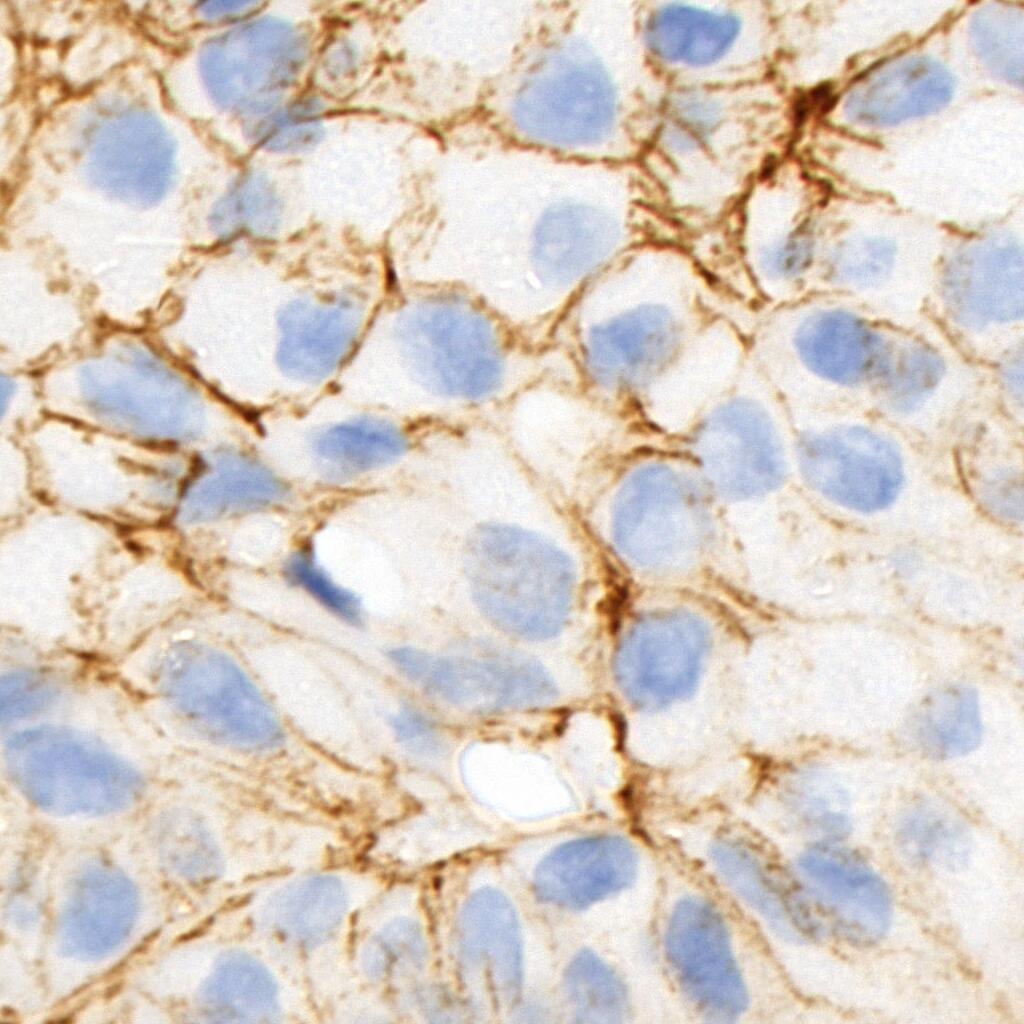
HER2 IHC of a breast tumor.
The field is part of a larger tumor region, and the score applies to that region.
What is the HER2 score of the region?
IHC score of the tumor region: 2+, equivocal. One field does not decide a patient's score, which is read over all tumor cells in the specimen.